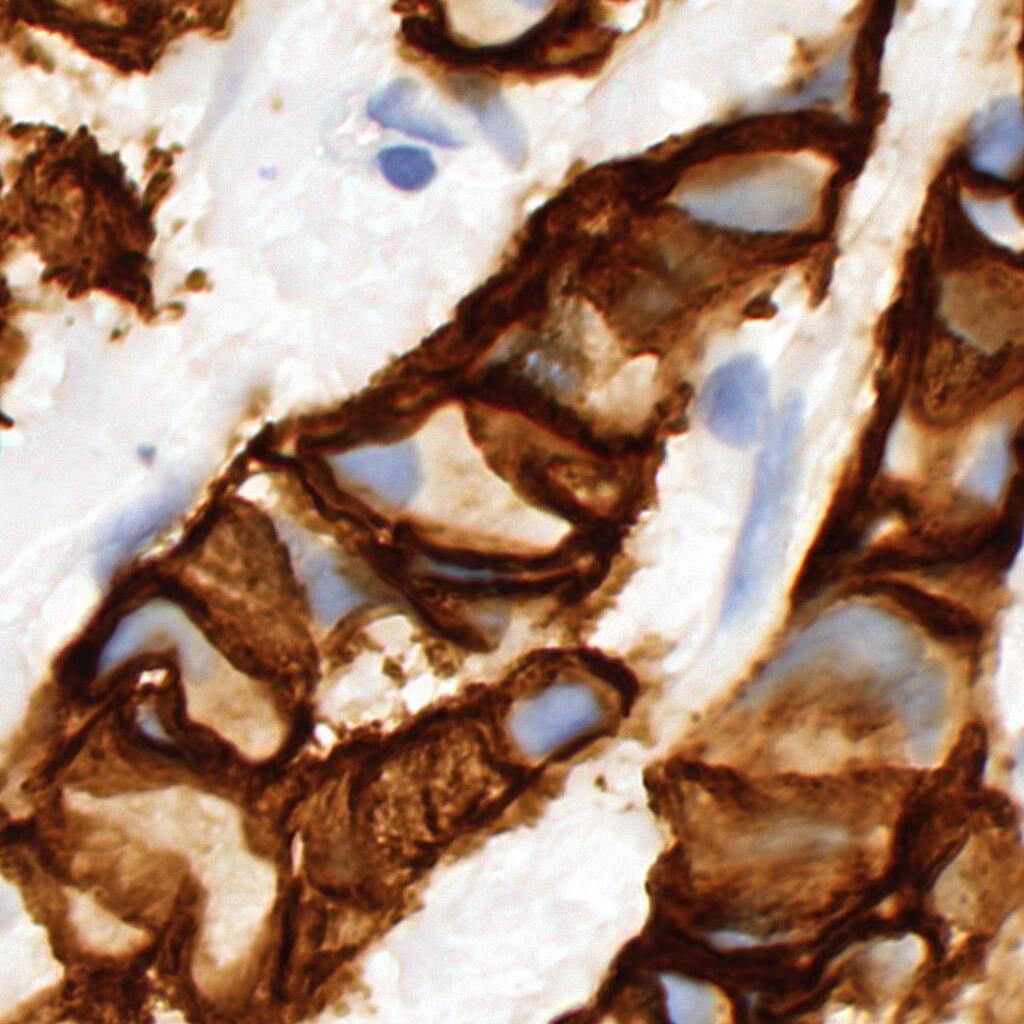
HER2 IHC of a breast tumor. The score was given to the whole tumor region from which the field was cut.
Region's HER2 IHC score: 3+
Interpretation: positive